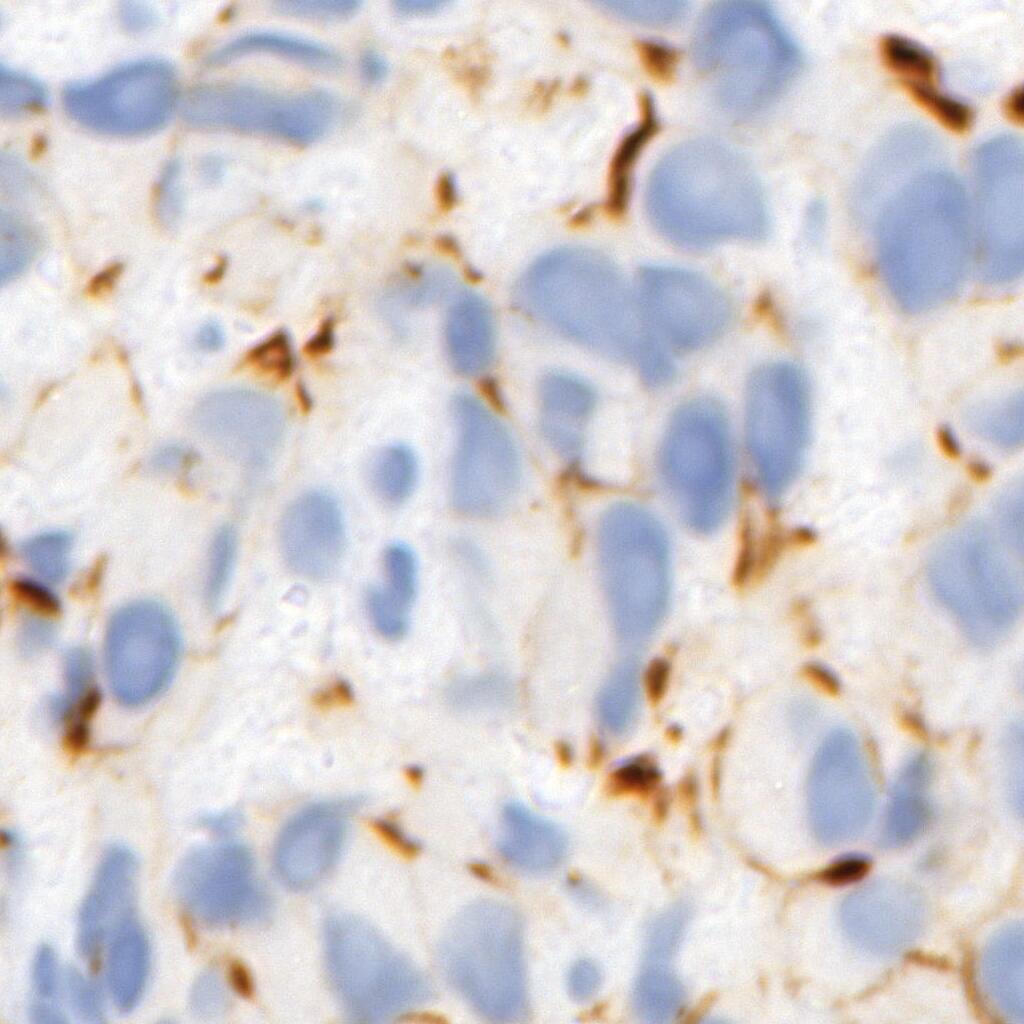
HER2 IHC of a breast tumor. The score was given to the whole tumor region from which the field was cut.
Region's HER2 IHC score: 1+
Interpretation: negative